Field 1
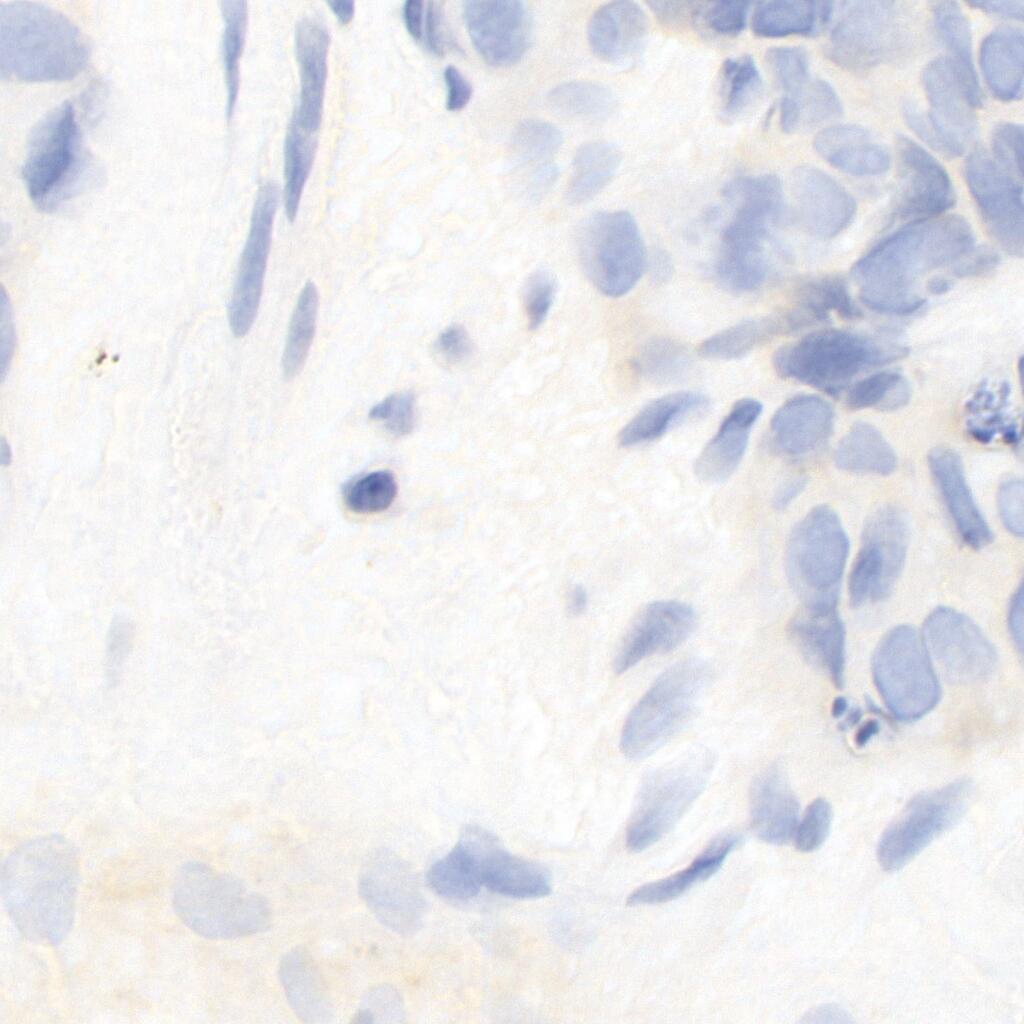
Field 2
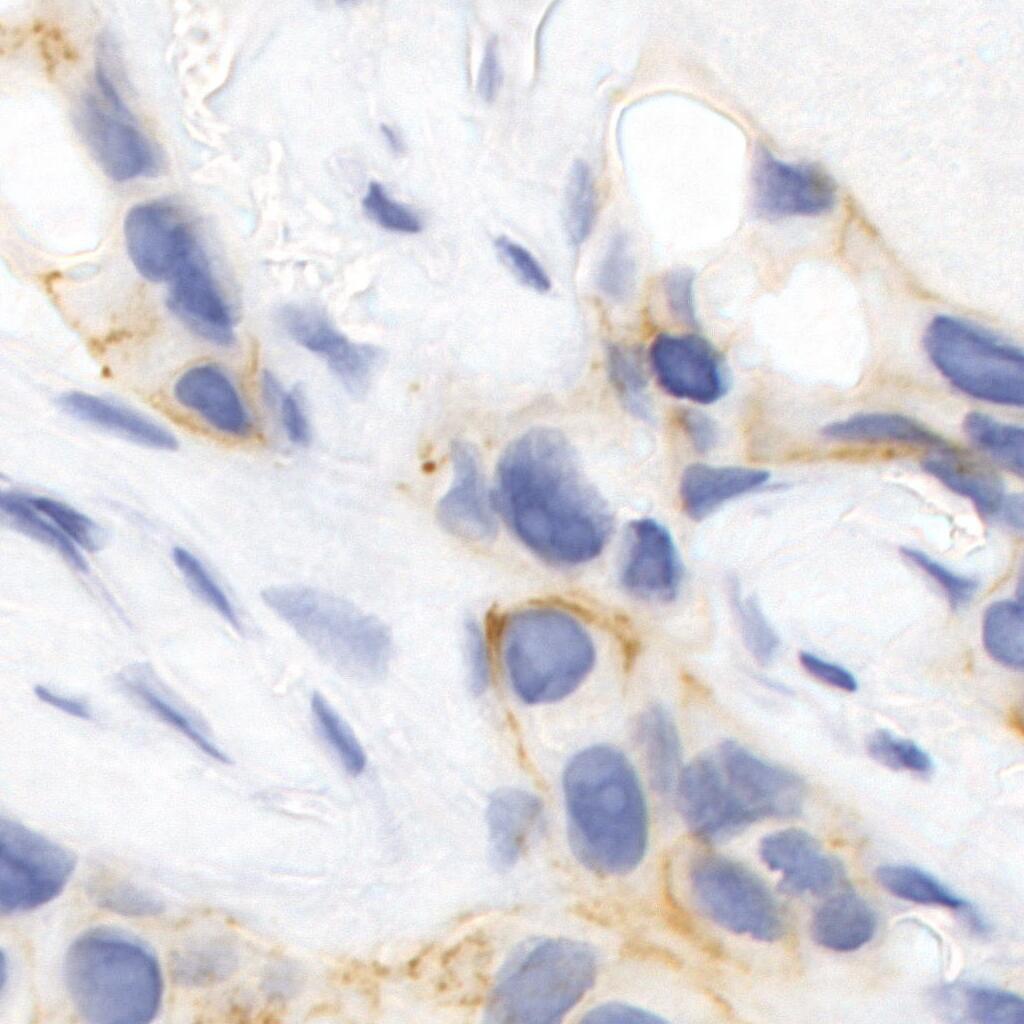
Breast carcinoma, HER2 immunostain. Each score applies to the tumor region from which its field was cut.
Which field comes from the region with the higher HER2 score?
The region of Field 2 (1+) scores higher than the region of Field 1 (0).
Field 1: negative.
Field 2: negative.